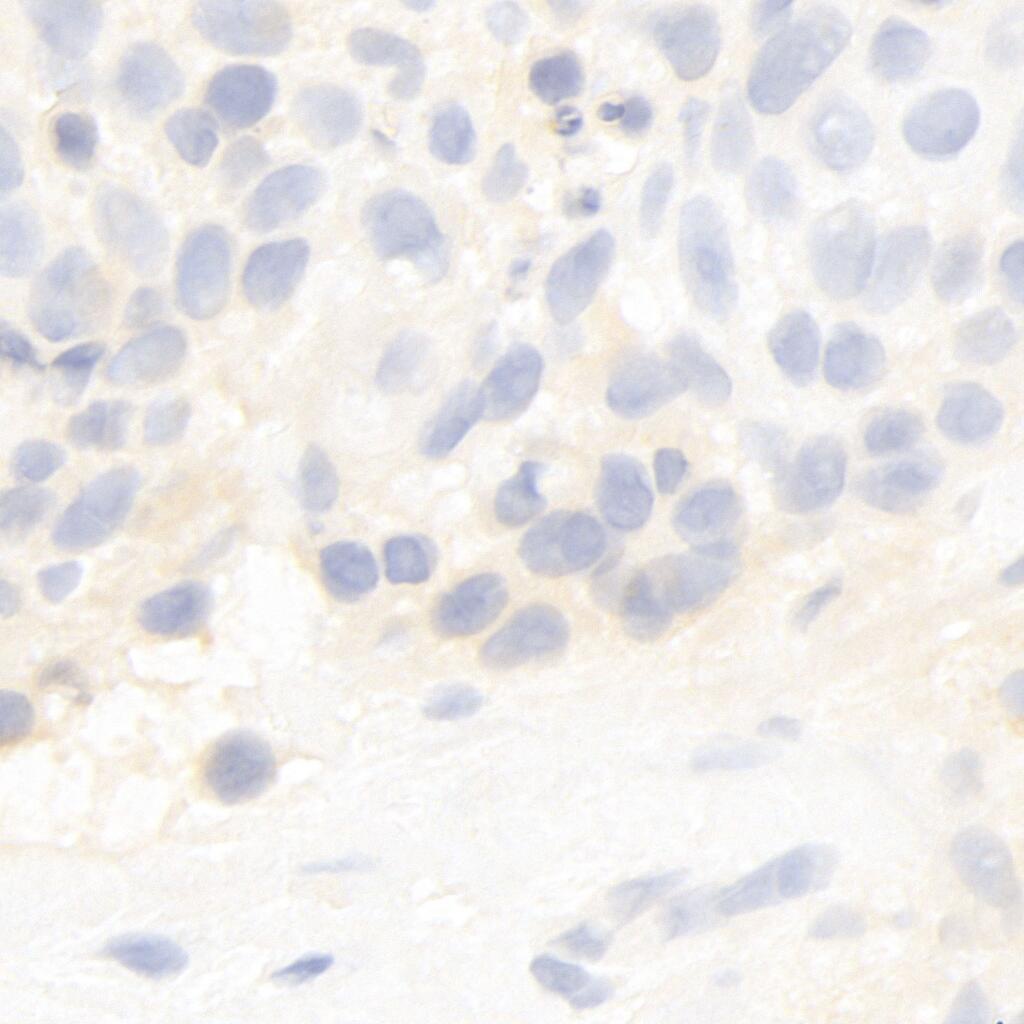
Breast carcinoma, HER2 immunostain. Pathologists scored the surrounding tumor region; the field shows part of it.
{"region_her2_score": "0", "interpretation": "negative"}